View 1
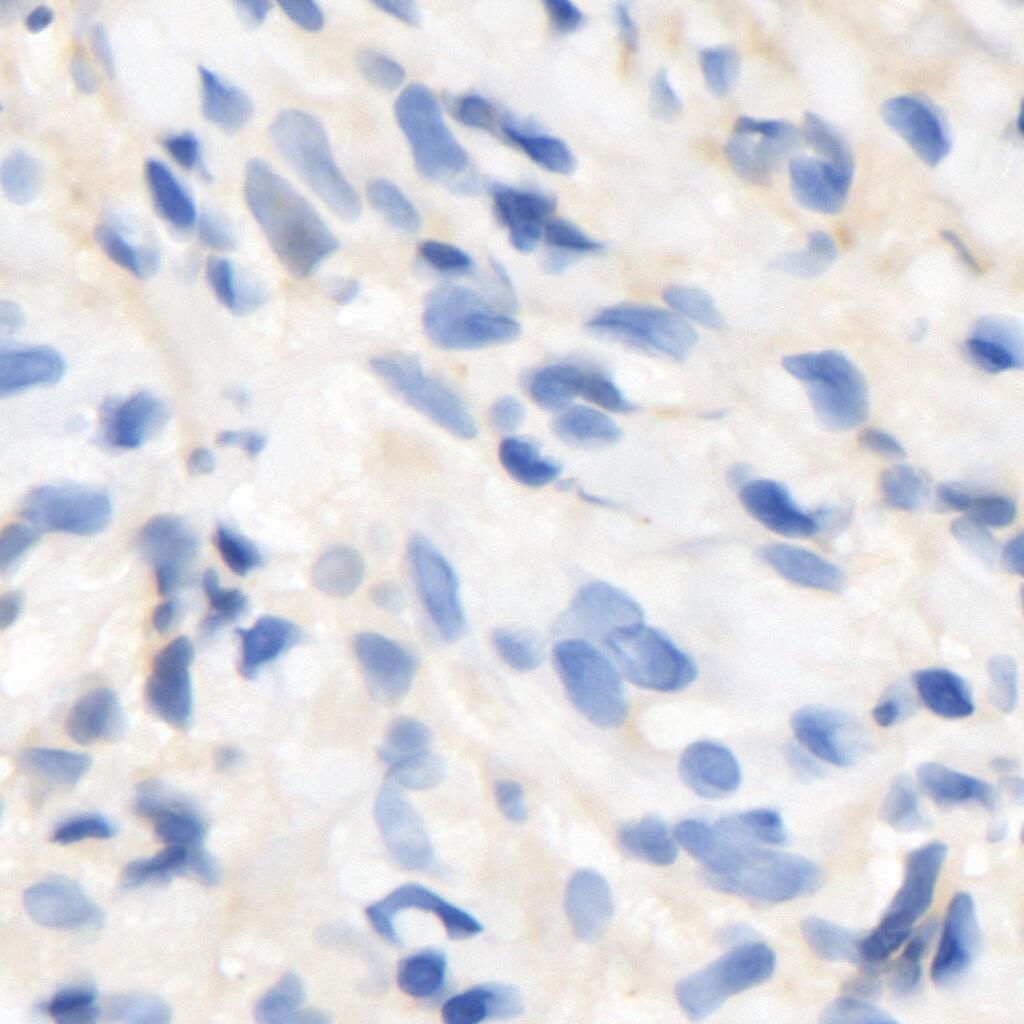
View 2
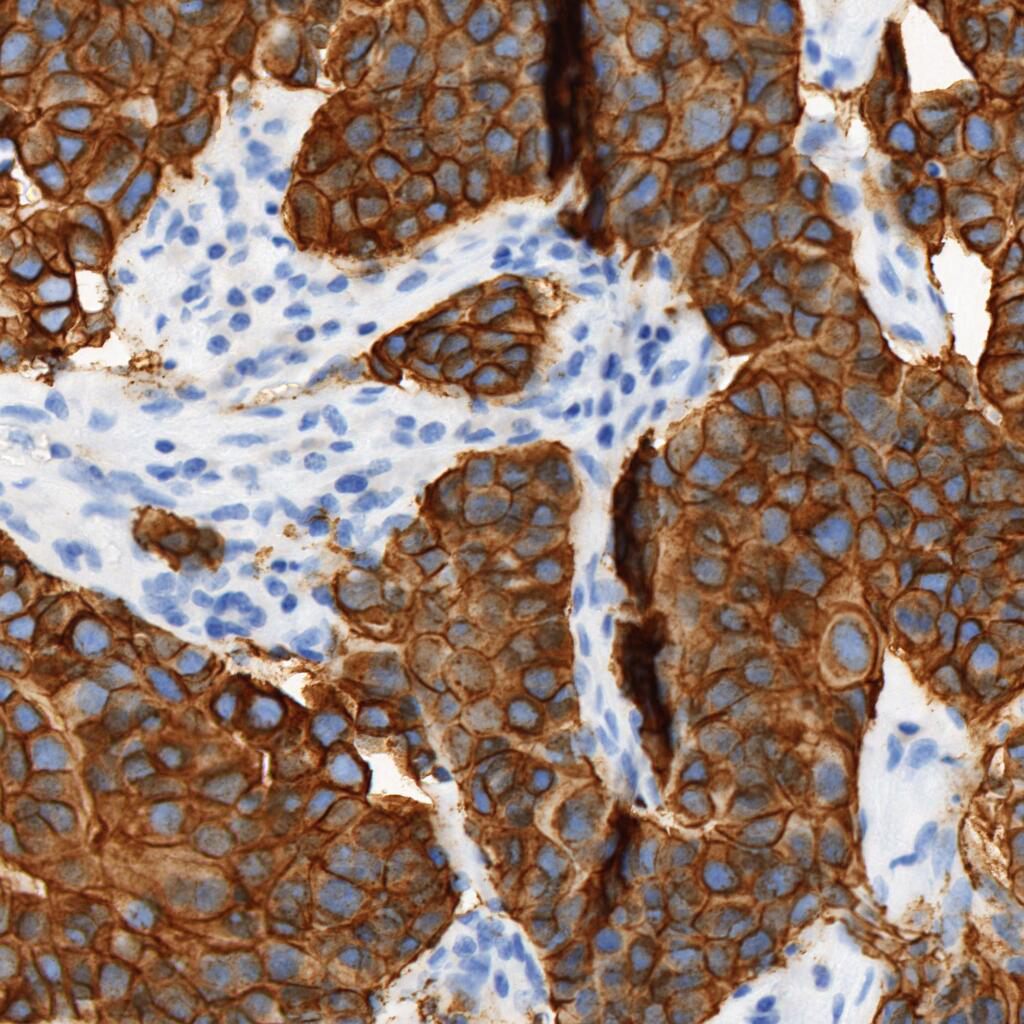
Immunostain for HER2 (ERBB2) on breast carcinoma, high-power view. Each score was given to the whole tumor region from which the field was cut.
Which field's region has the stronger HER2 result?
The region of View 2 (3+) scores higher than the region of View 1 (0).
View 1: negative.
View 2: positive.